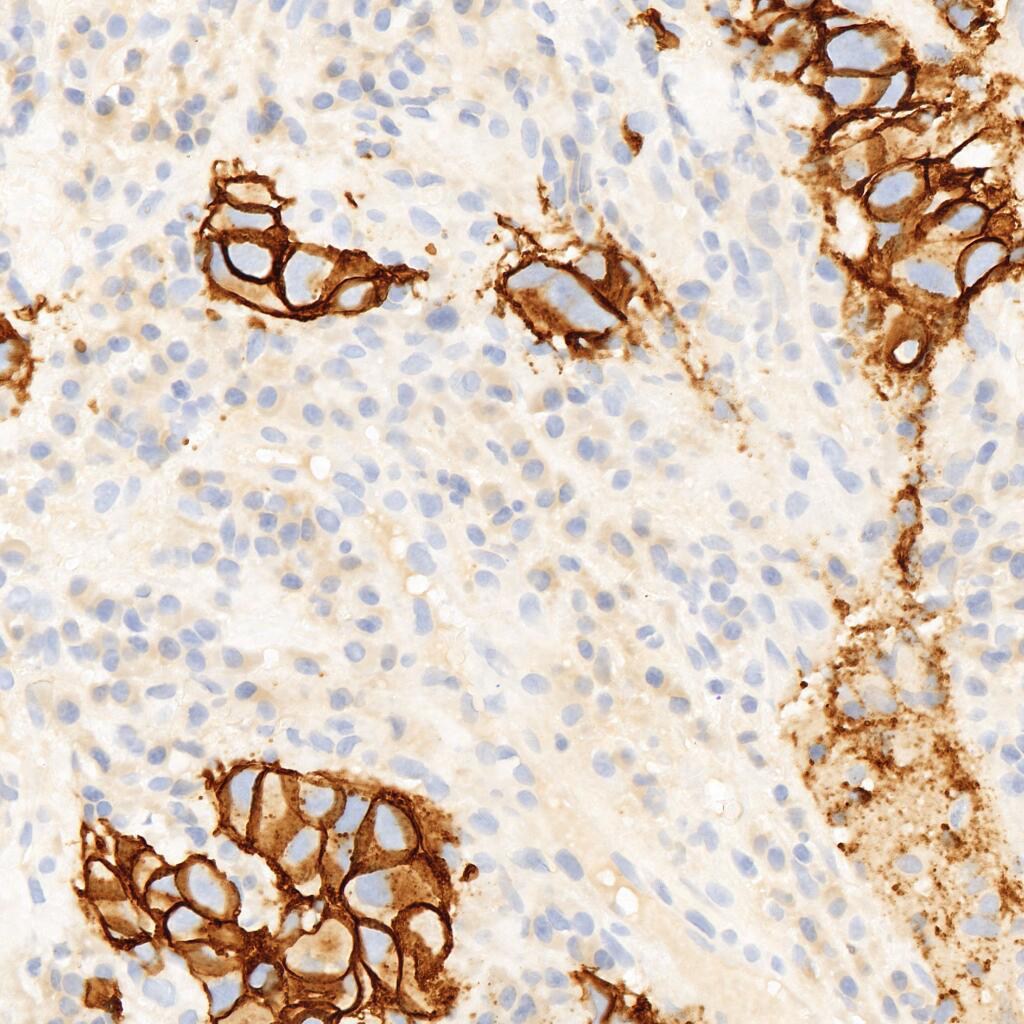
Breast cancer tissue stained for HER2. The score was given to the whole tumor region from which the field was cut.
The region is positive for HER2 by immunohistochemistry (score 3+).